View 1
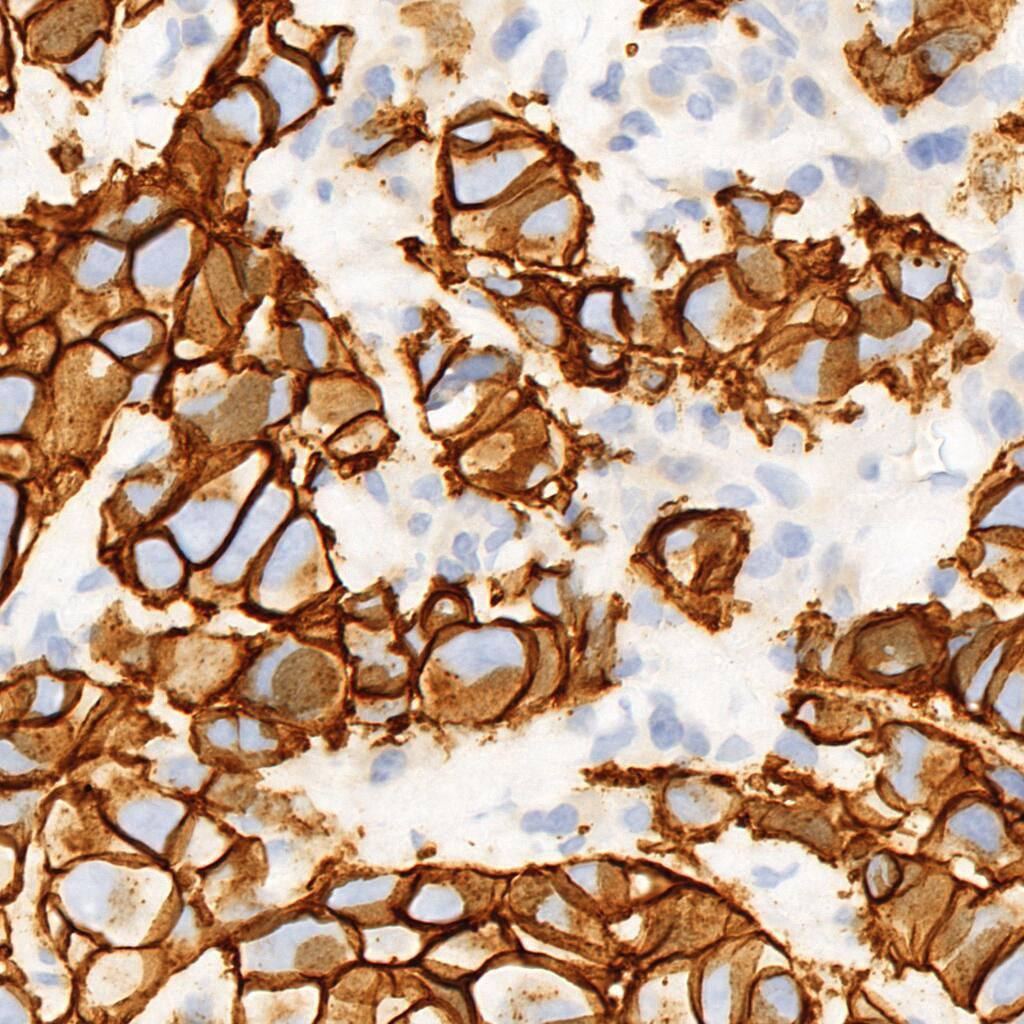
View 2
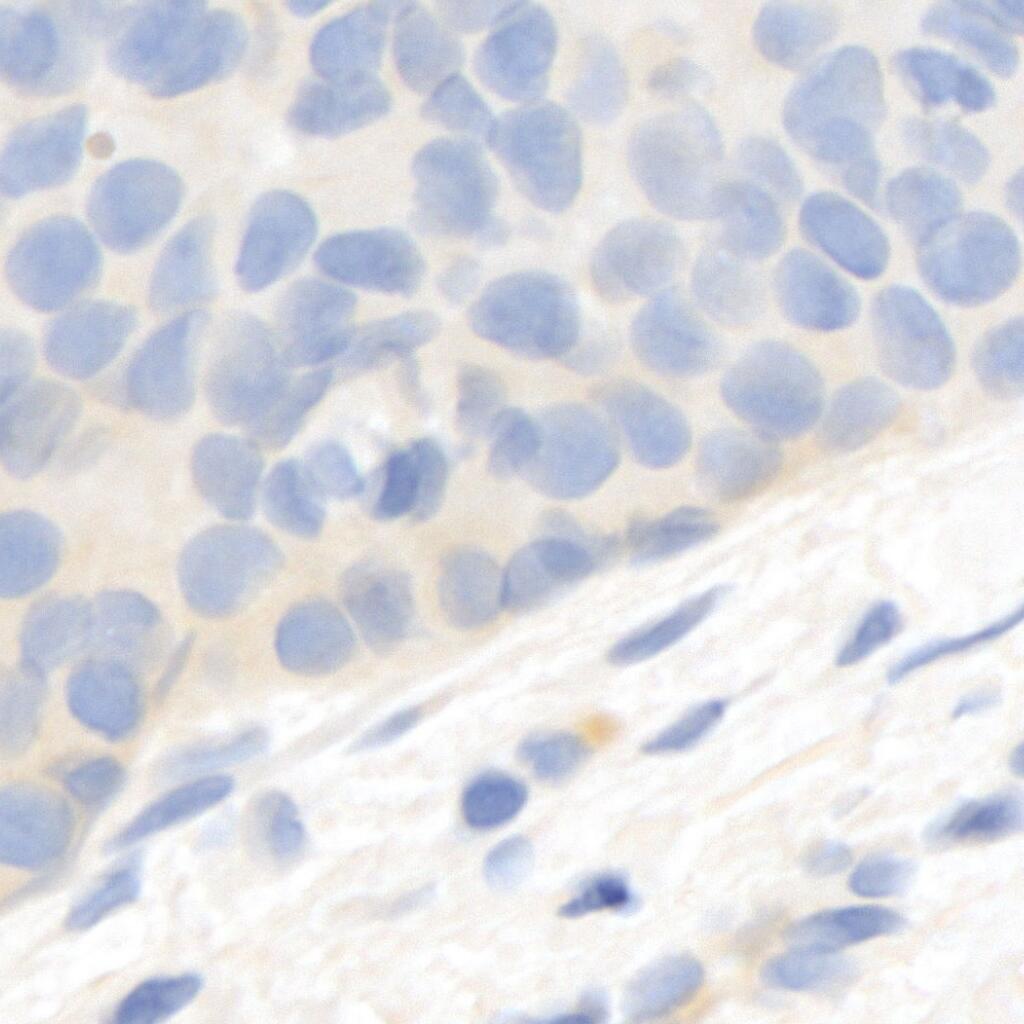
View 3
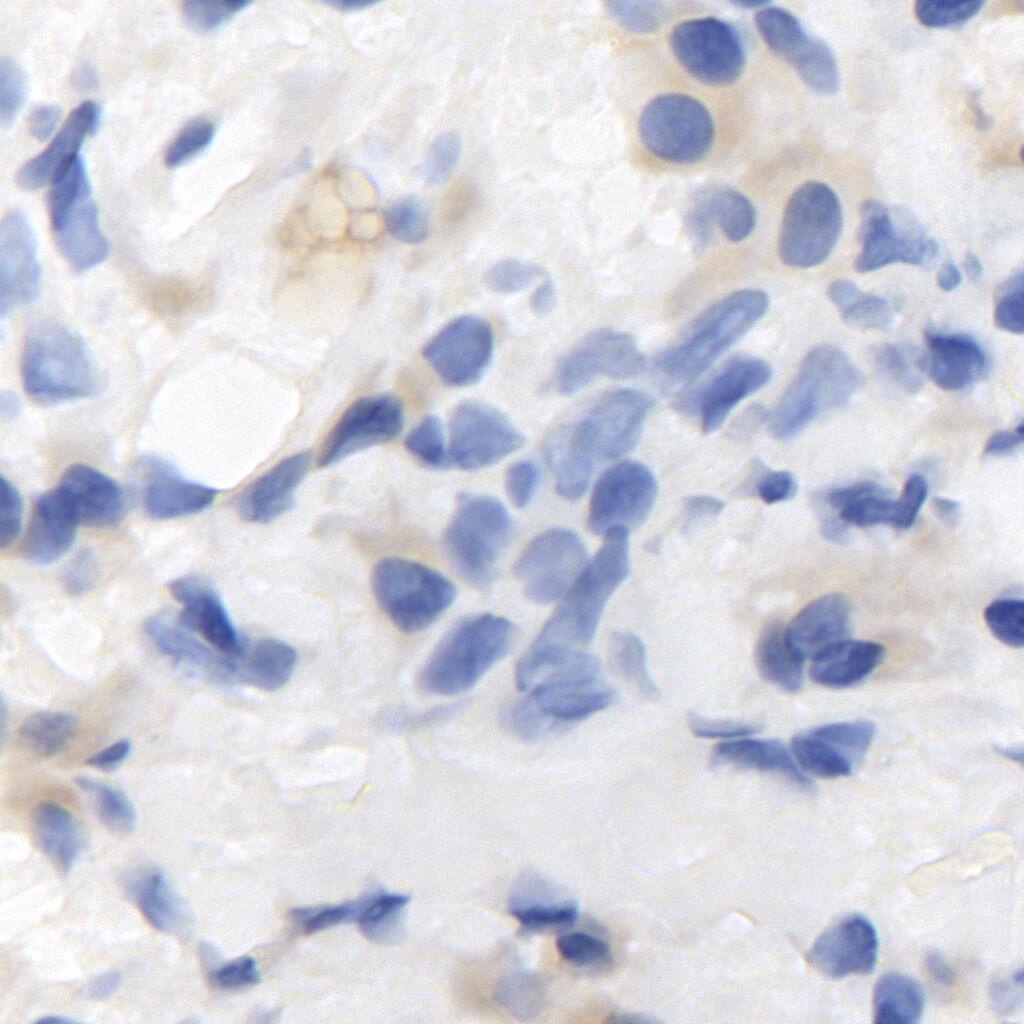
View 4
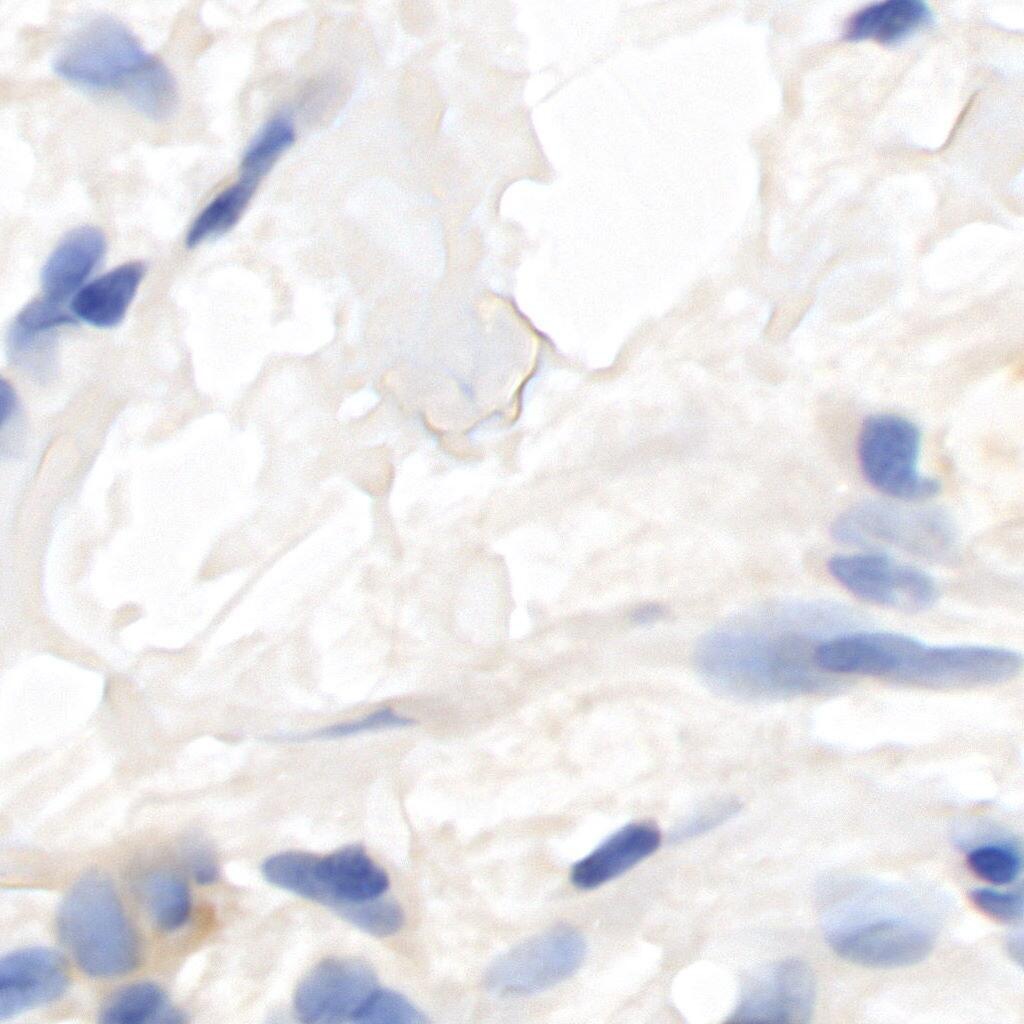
HER2 immunohistochemistry of breast cancer at high magnification.
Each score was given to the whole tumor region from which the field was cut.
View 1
The region scores 3+, which is positive. A patient's HER2 score is read over the whole tumor, not one field.
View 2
The region scores 0, which is negative.
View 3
The region scores 0, which is negative.
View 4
The region is negative for HER2 by immunohistochemistry (score 1+).